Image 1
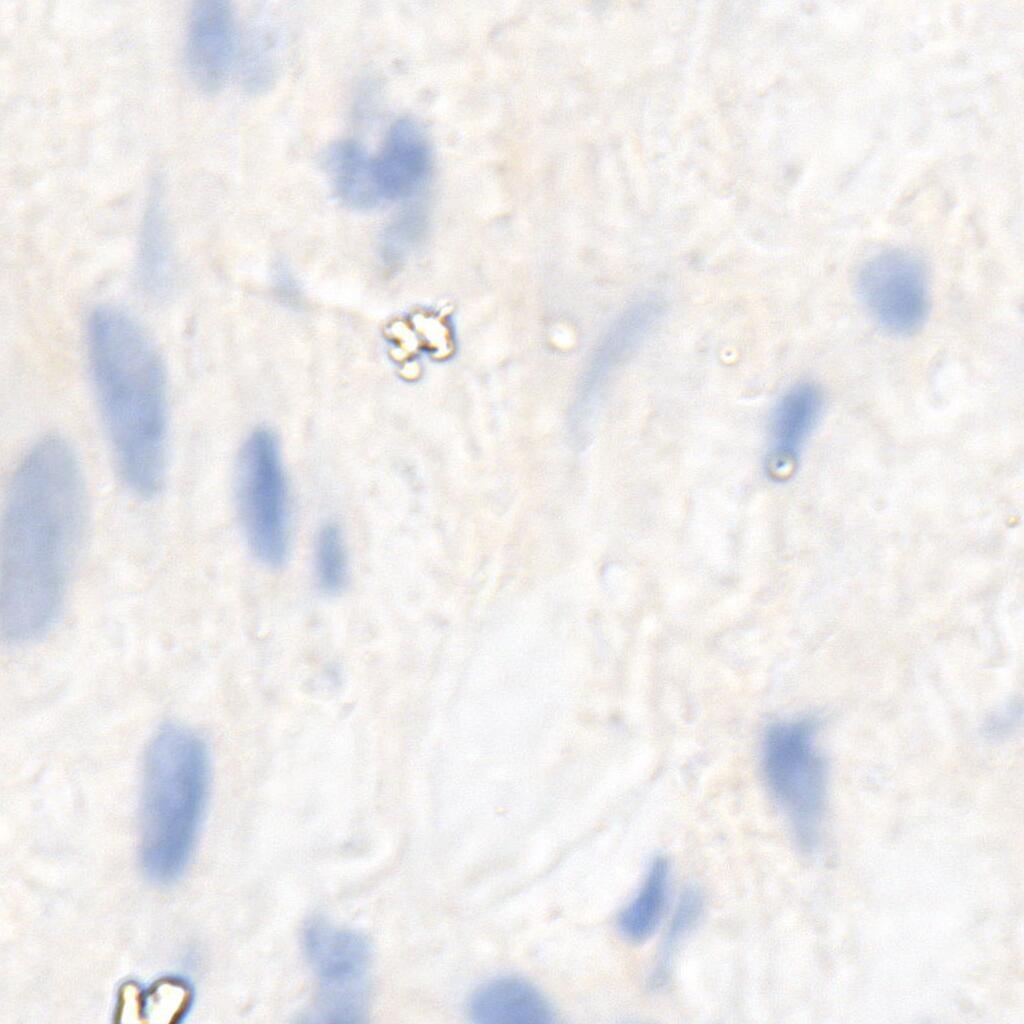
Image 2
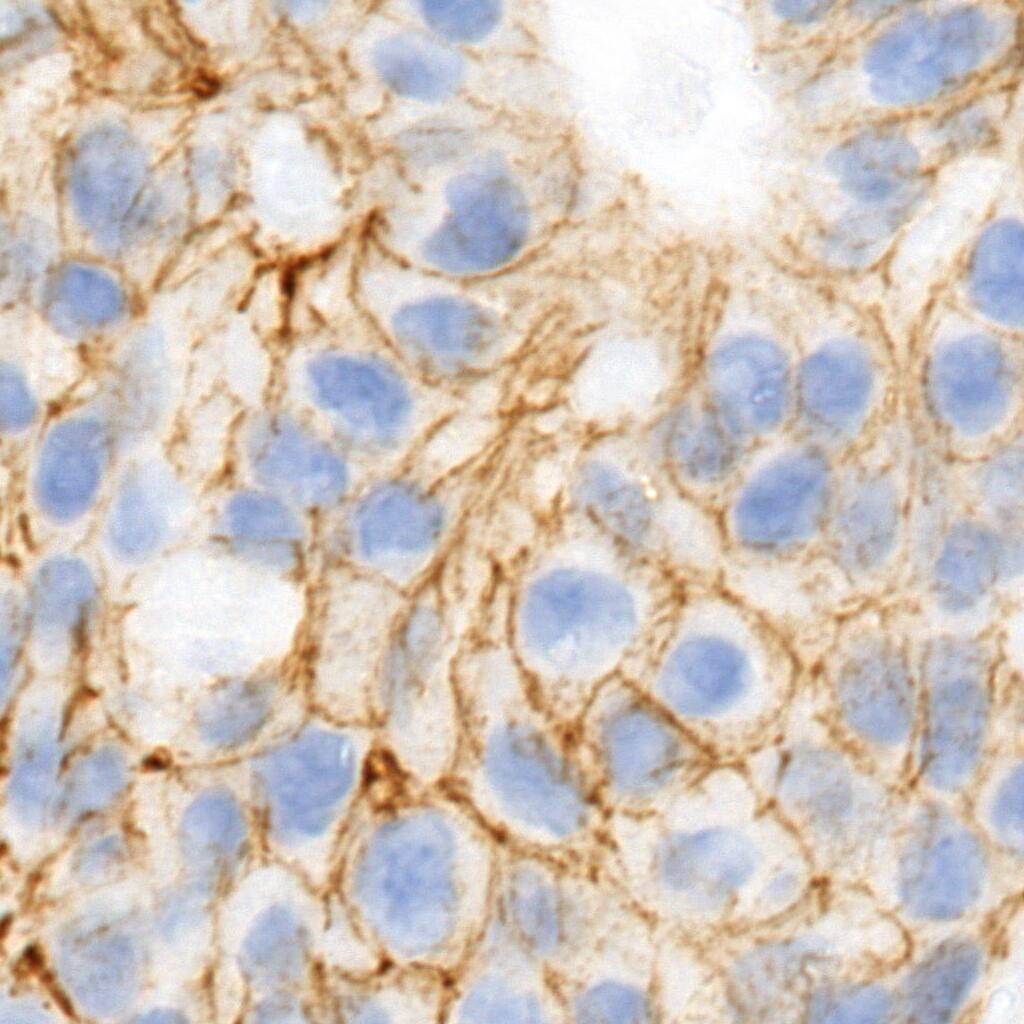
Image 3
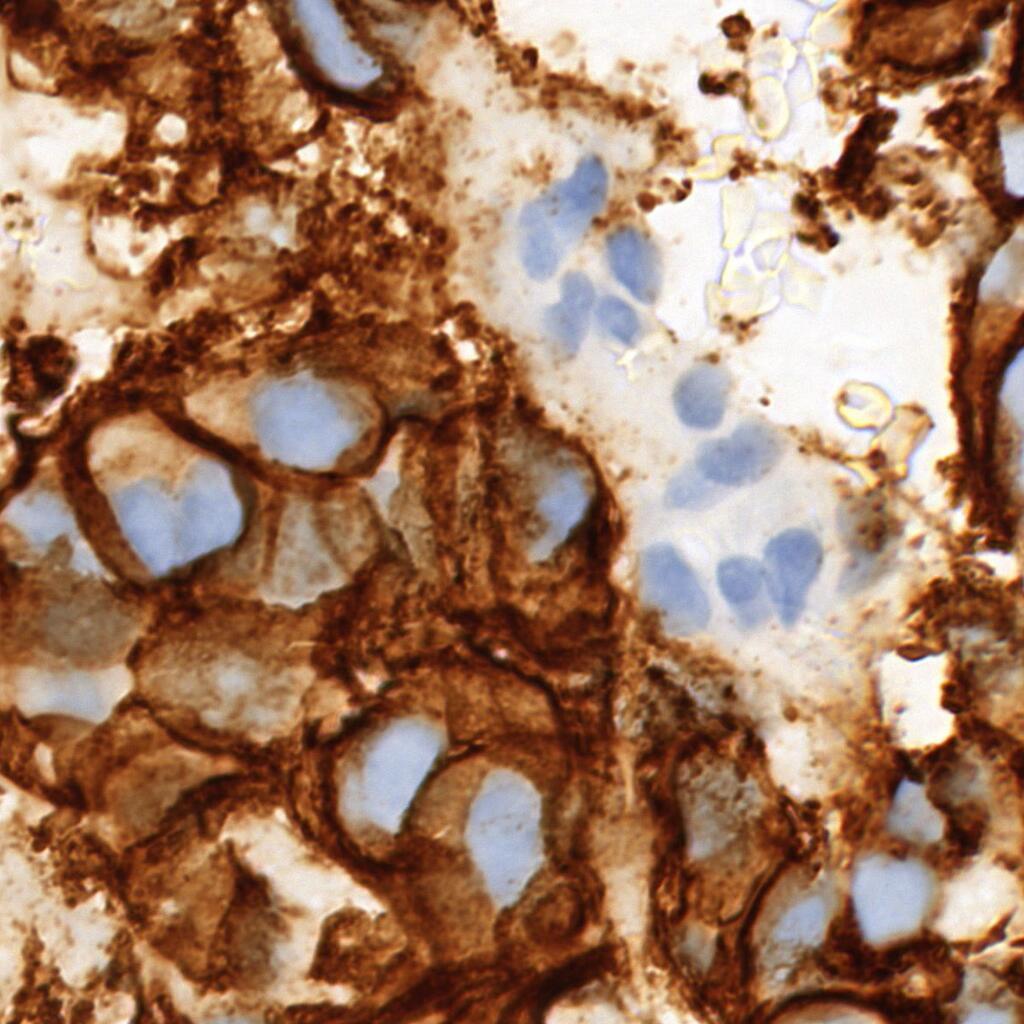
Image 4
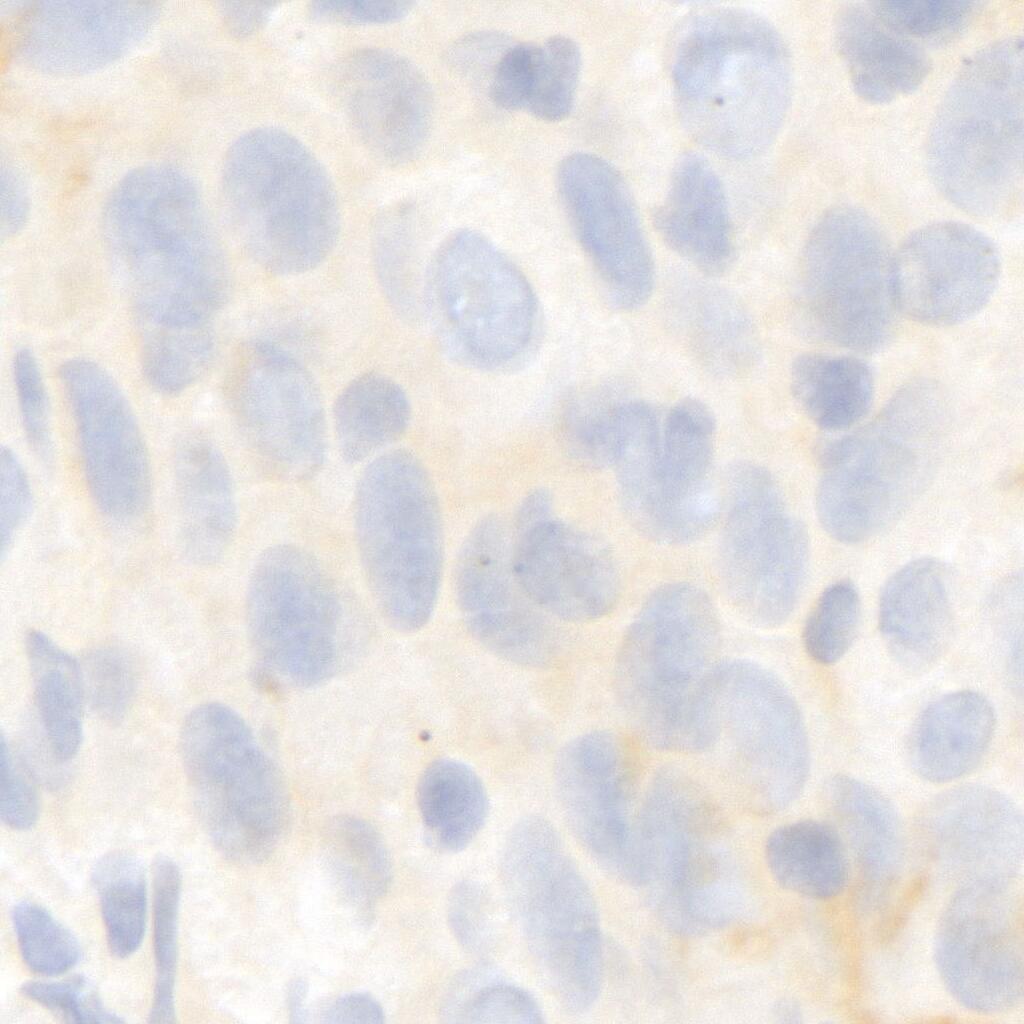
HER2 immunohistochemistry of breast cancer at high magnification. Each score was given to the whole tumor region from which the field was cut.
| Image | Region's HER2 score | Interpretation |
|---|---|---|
| 1 | 0 | negative |
| 2 | 2+ | equivocal |
| 3 | 3+ | positive |
| 4 | 1+ | negative |